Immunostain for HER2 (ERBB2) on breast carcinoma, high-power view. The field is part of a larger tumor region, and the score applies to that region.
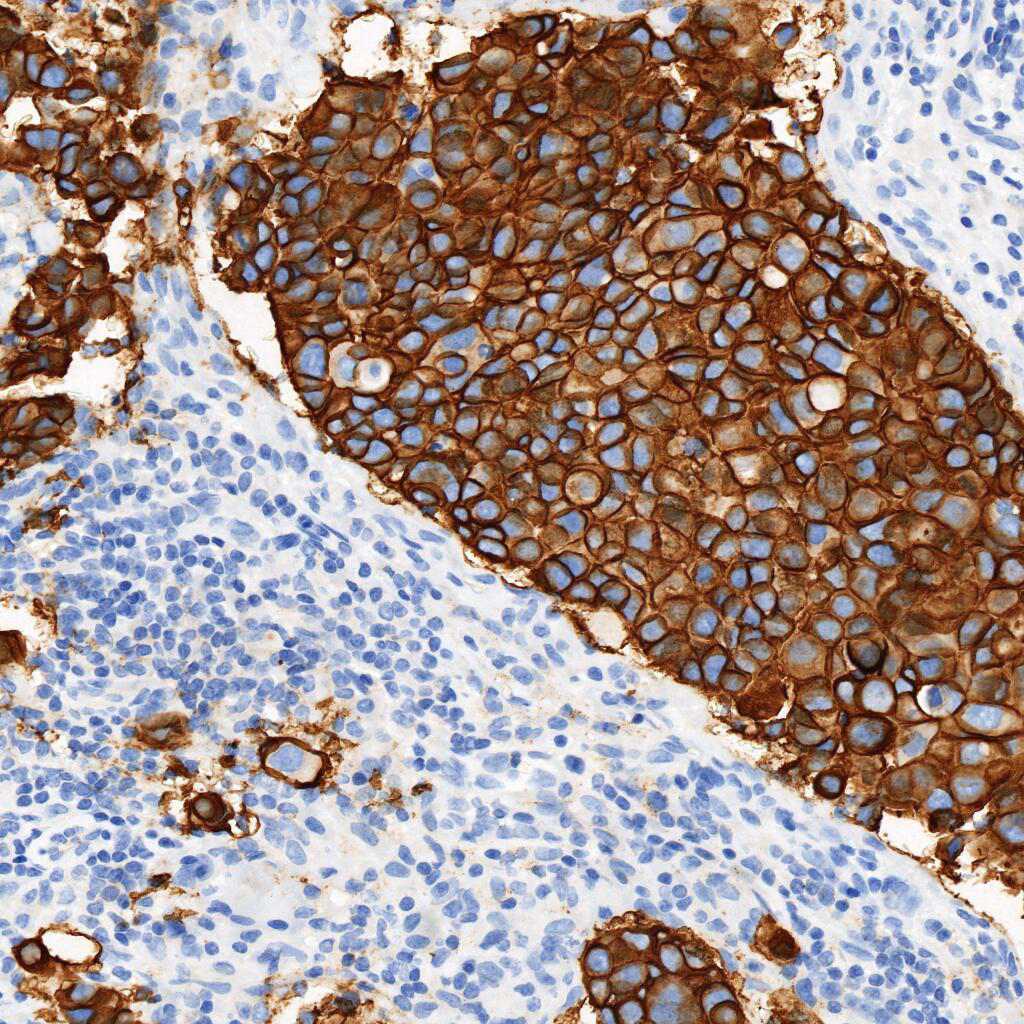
IHC score of the tumor region: 3+ (positive).